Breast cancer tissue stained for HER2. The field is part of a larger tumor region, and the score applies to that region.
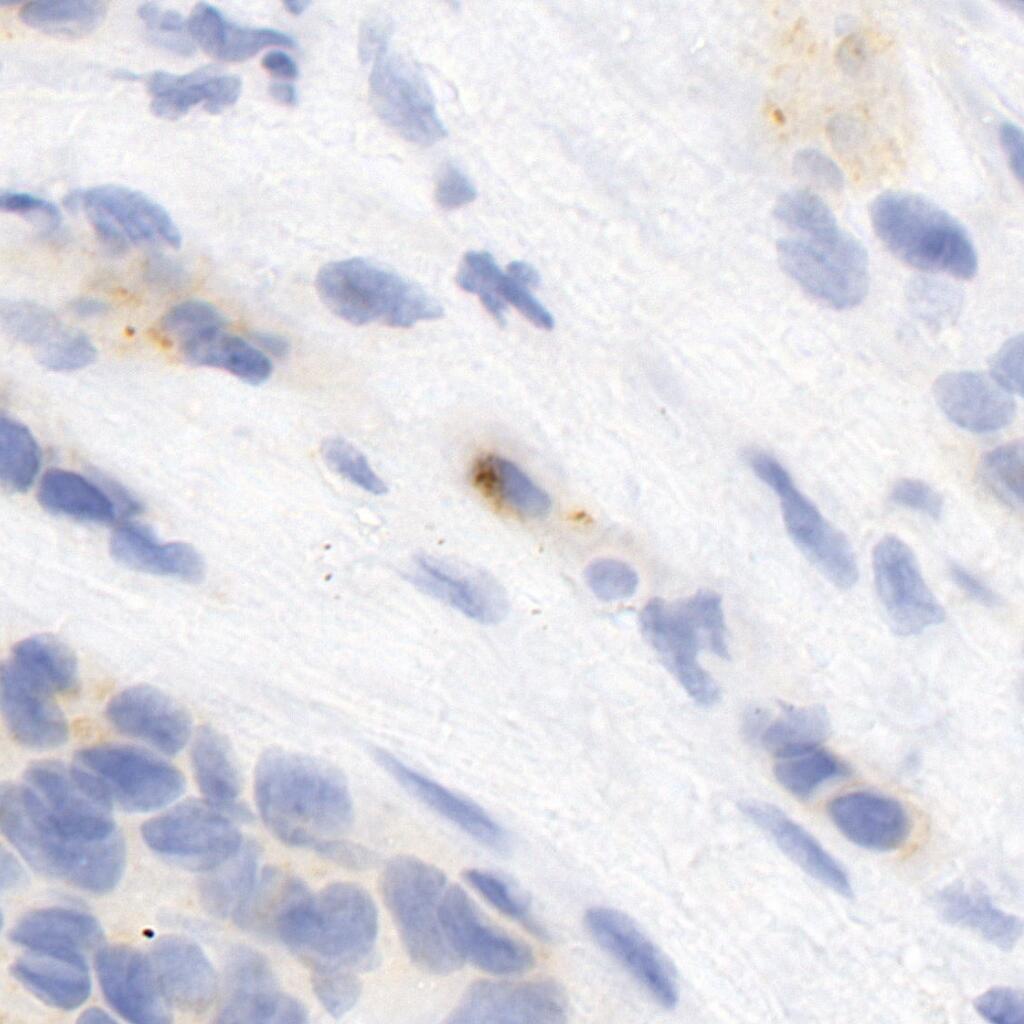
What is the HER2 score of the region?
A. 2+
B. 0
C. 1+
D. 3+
B. 0